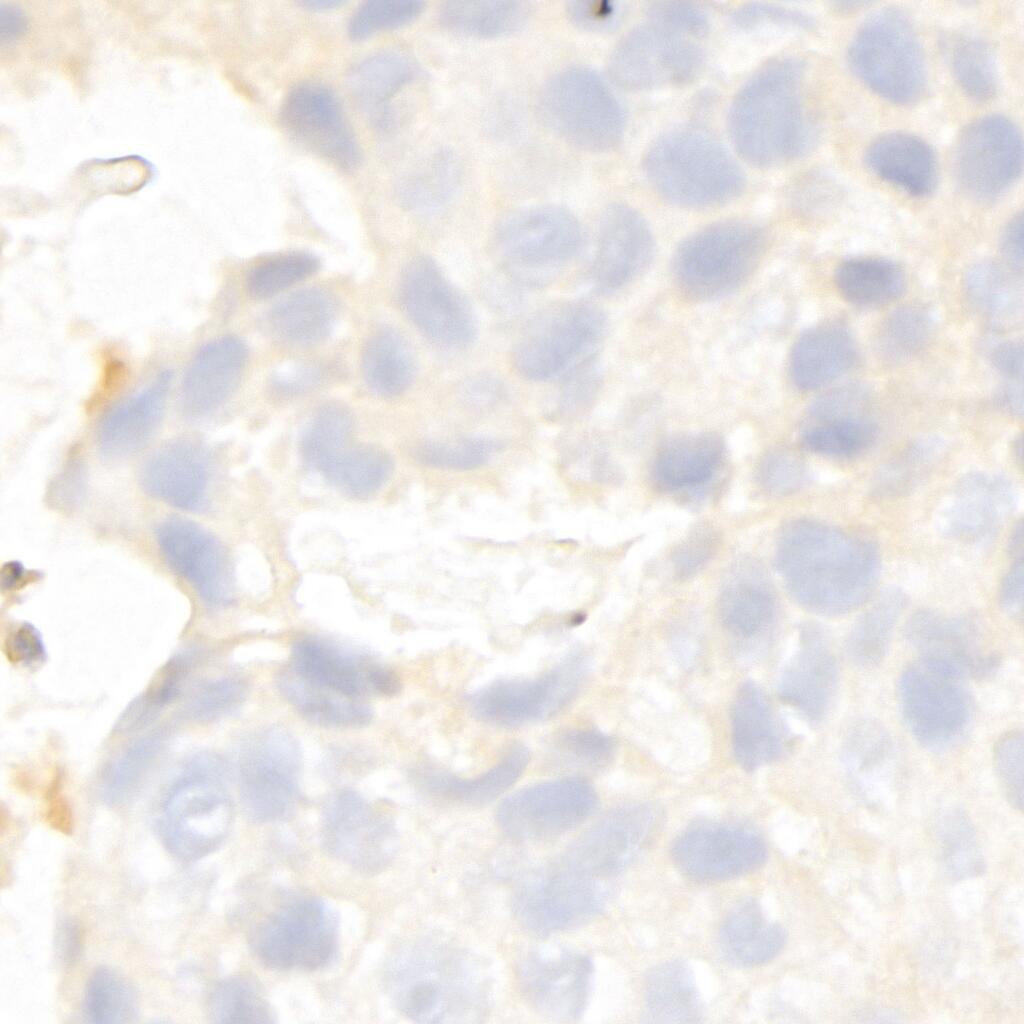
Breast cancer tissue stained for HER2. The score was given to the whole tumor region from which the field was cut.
{"region_her2_score": "0", "interpretation": "negative"}